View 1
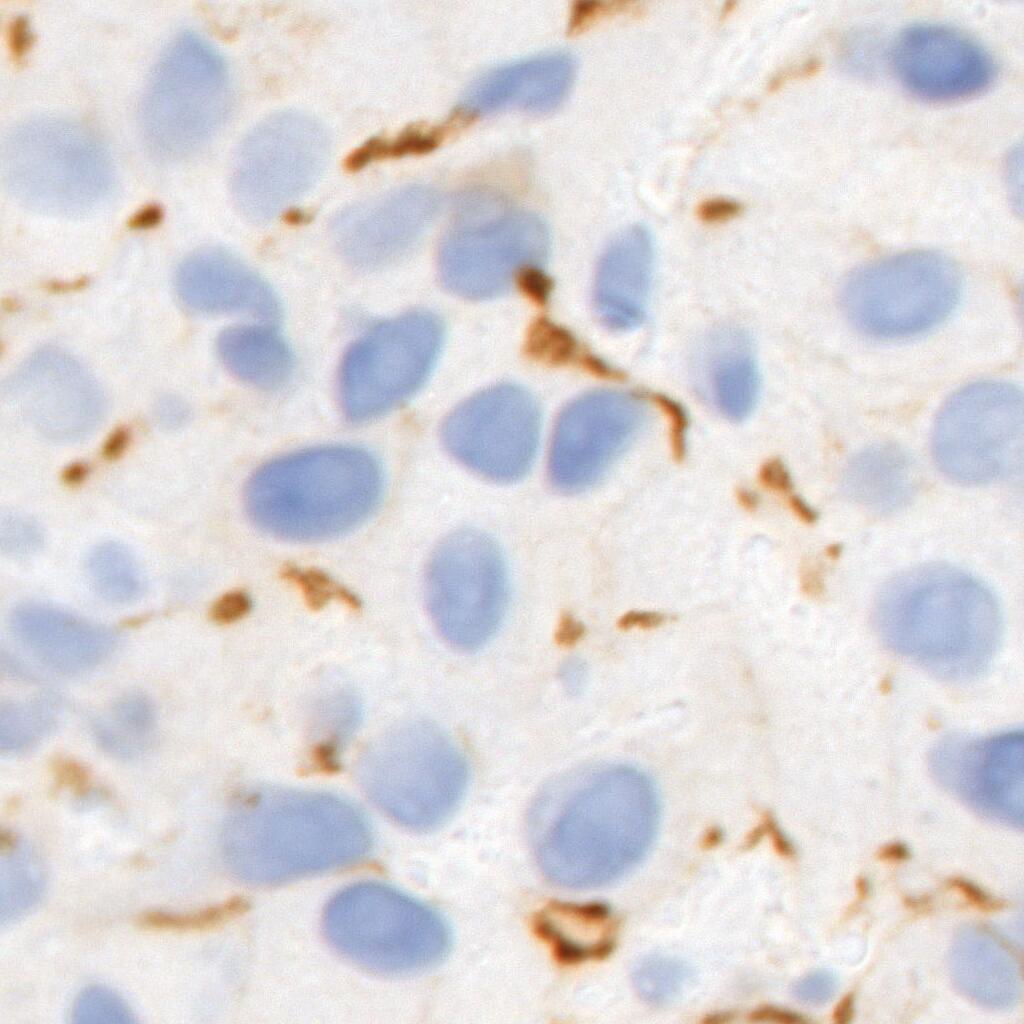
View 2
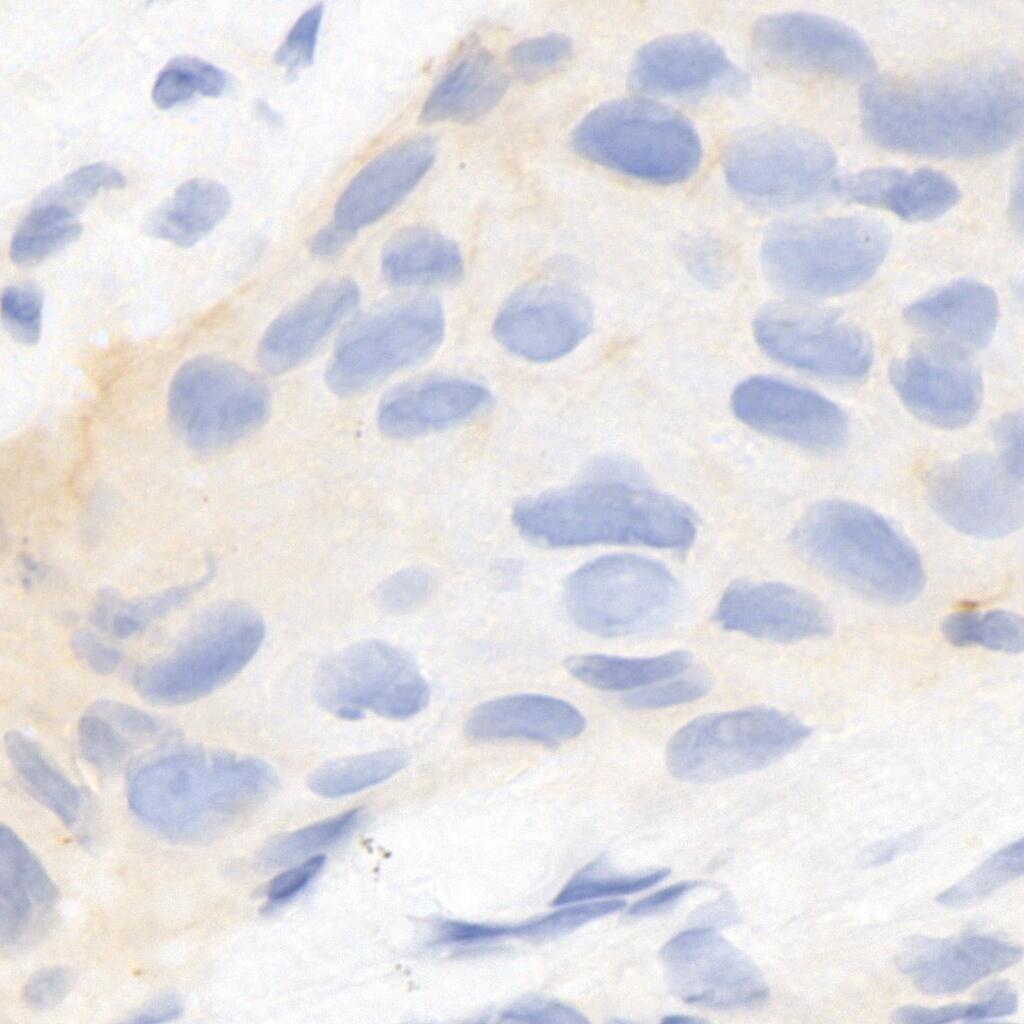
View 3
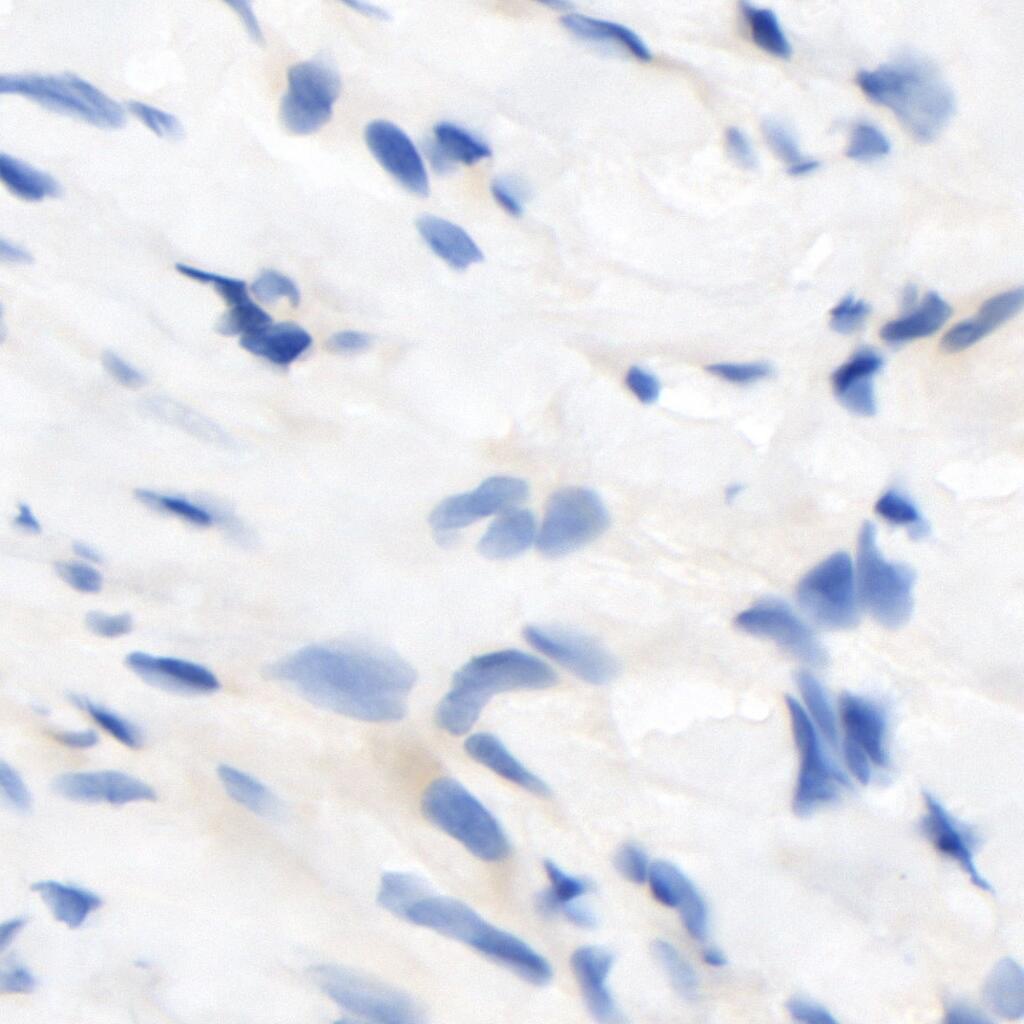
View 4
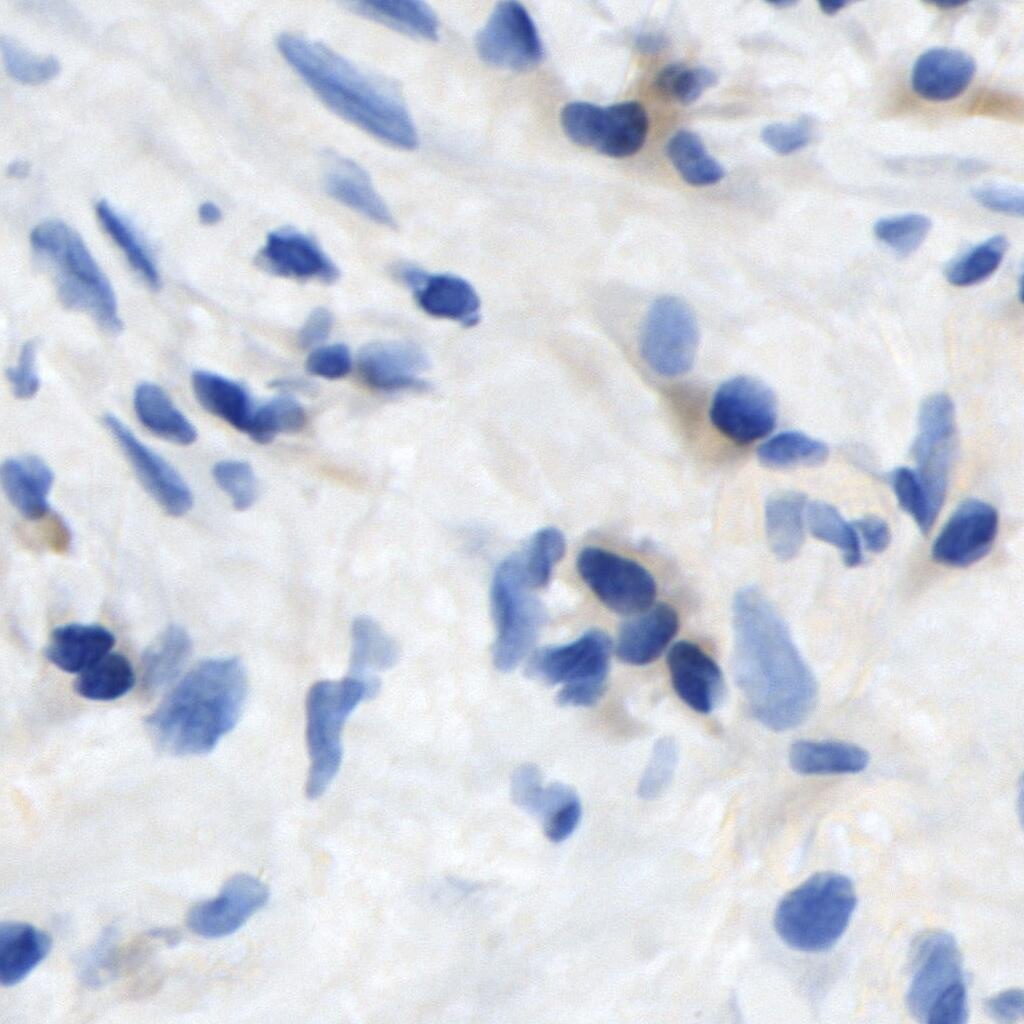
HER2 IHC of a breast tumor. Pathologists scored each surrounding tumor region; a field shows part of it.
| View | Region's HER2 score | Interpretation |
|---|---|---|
| 1 | 1+ | negative |
| 2 | 0 | negative |
| 3 | 0 | negative |
| 4 | 0 | negative |